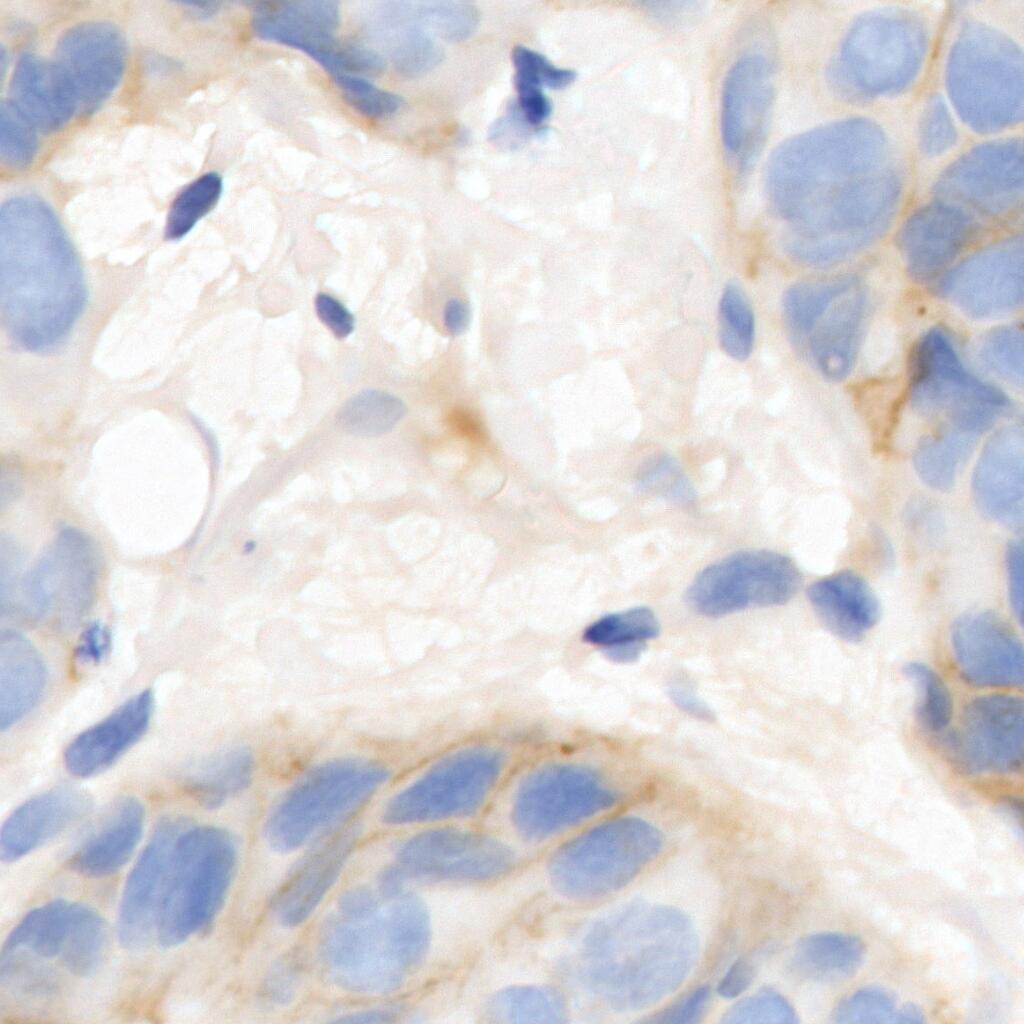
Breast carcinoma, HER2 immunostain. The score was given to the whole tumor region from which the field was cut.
The region scores 1+, a score defined as faint or weak, incomplete membrane staining. The result is negative.